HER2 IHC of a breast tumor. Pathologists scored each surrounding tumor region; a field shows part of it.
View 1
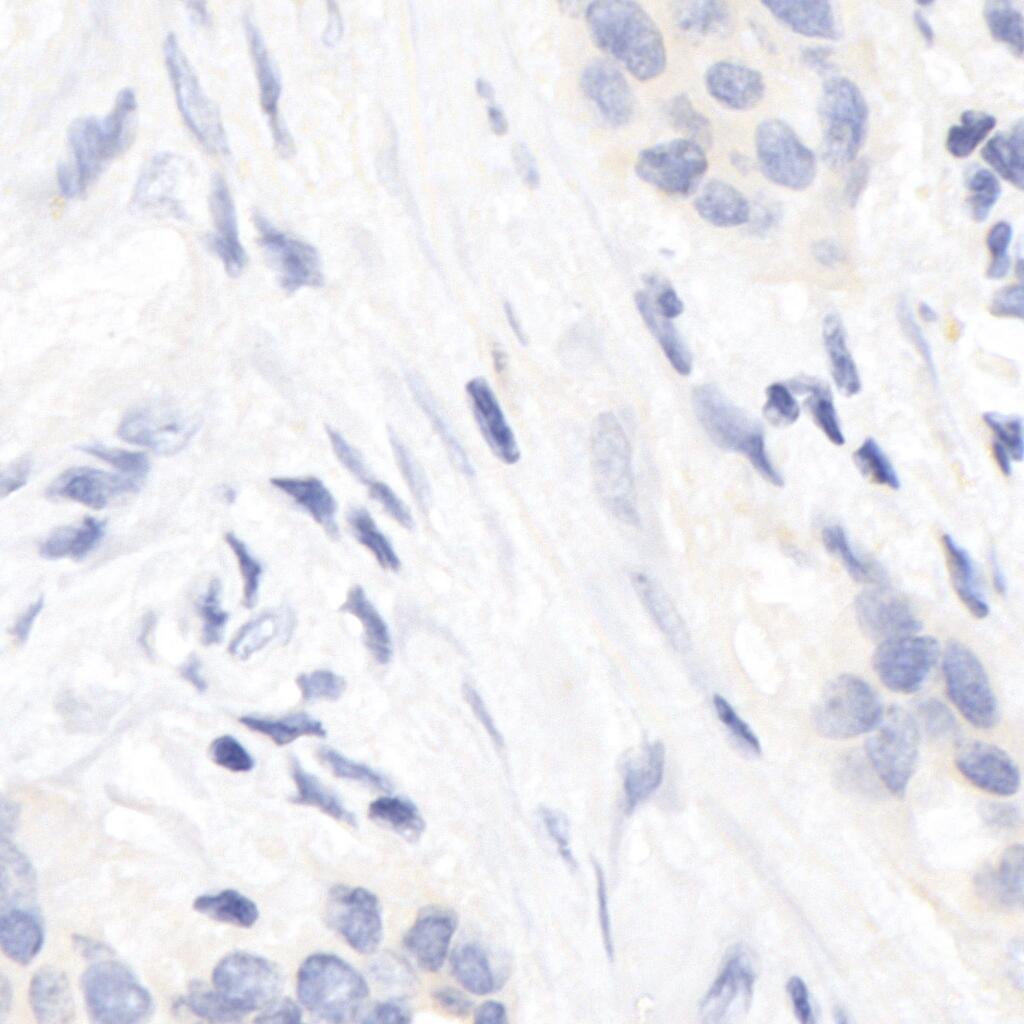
{"region_her2_score": "0", "interpretation": "negative"}
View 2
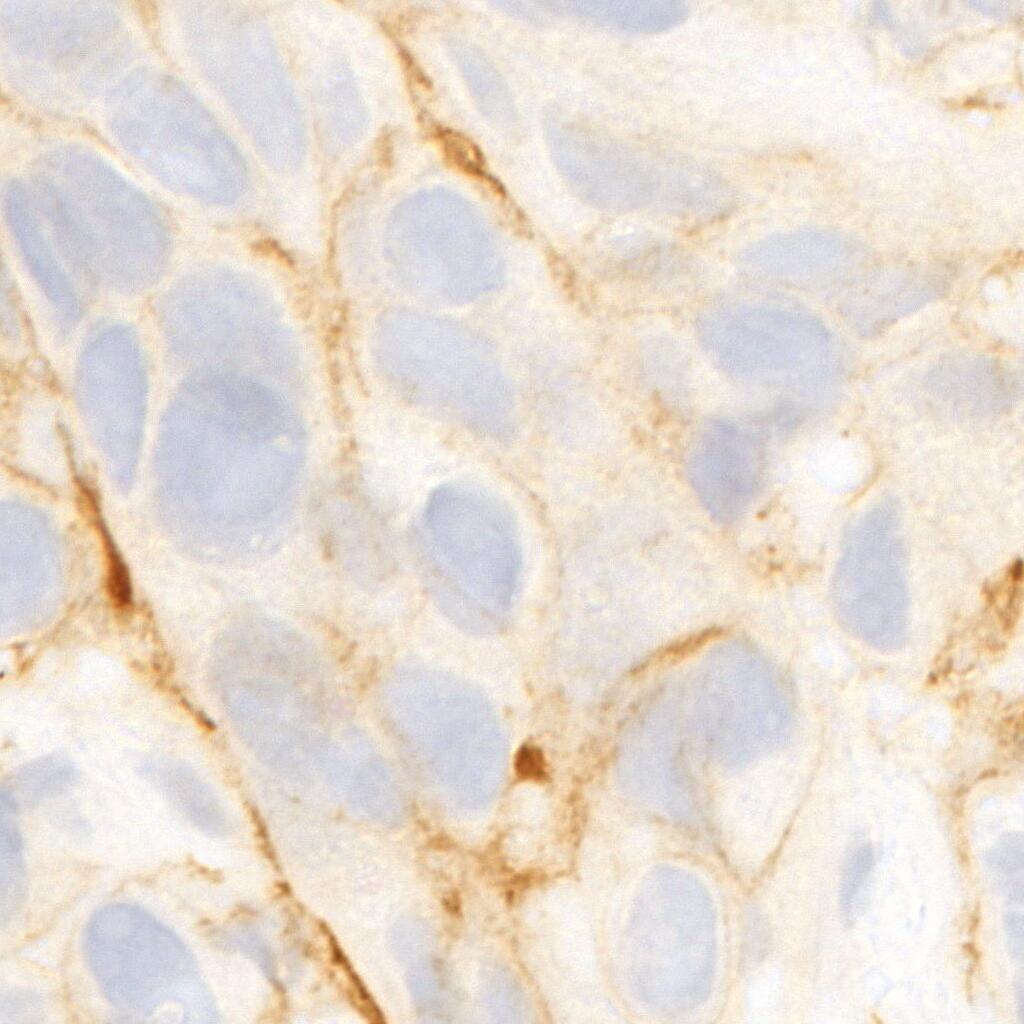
{"region_her2_ihc_score": "1+", "interpretation": "negative"}